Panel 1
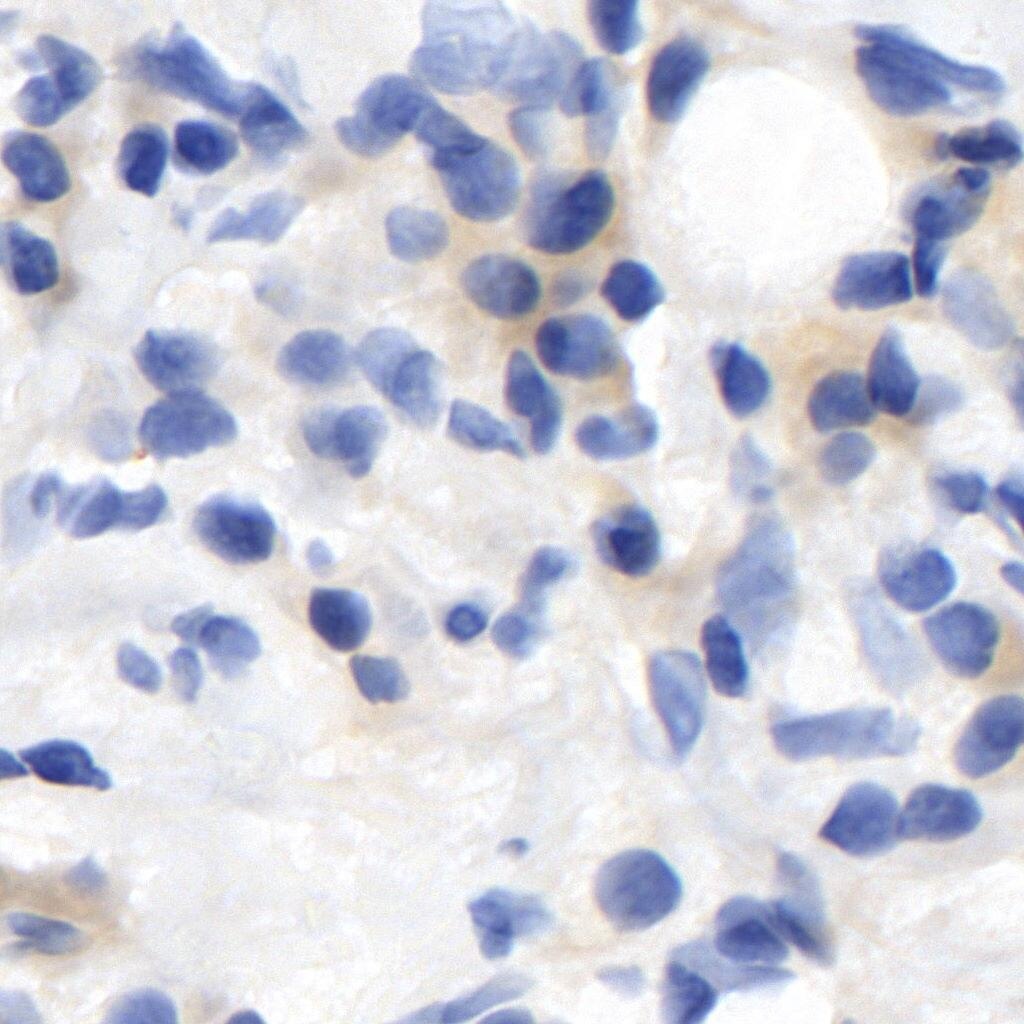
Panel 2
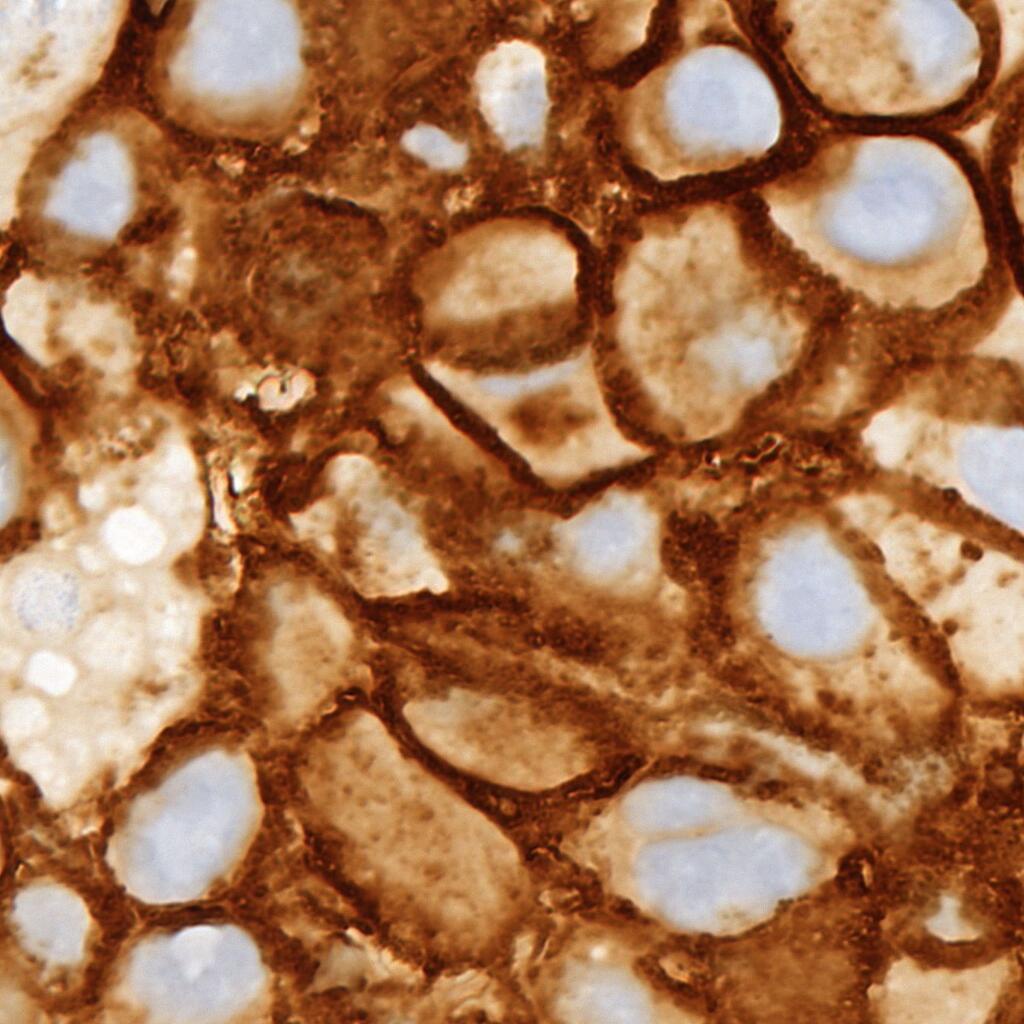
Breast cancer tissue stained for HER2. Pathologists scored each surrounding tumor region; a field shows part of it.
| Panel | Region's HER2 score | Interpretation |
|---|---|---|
| 1 | 0 | negative |
| 2 | 3+ | positive |